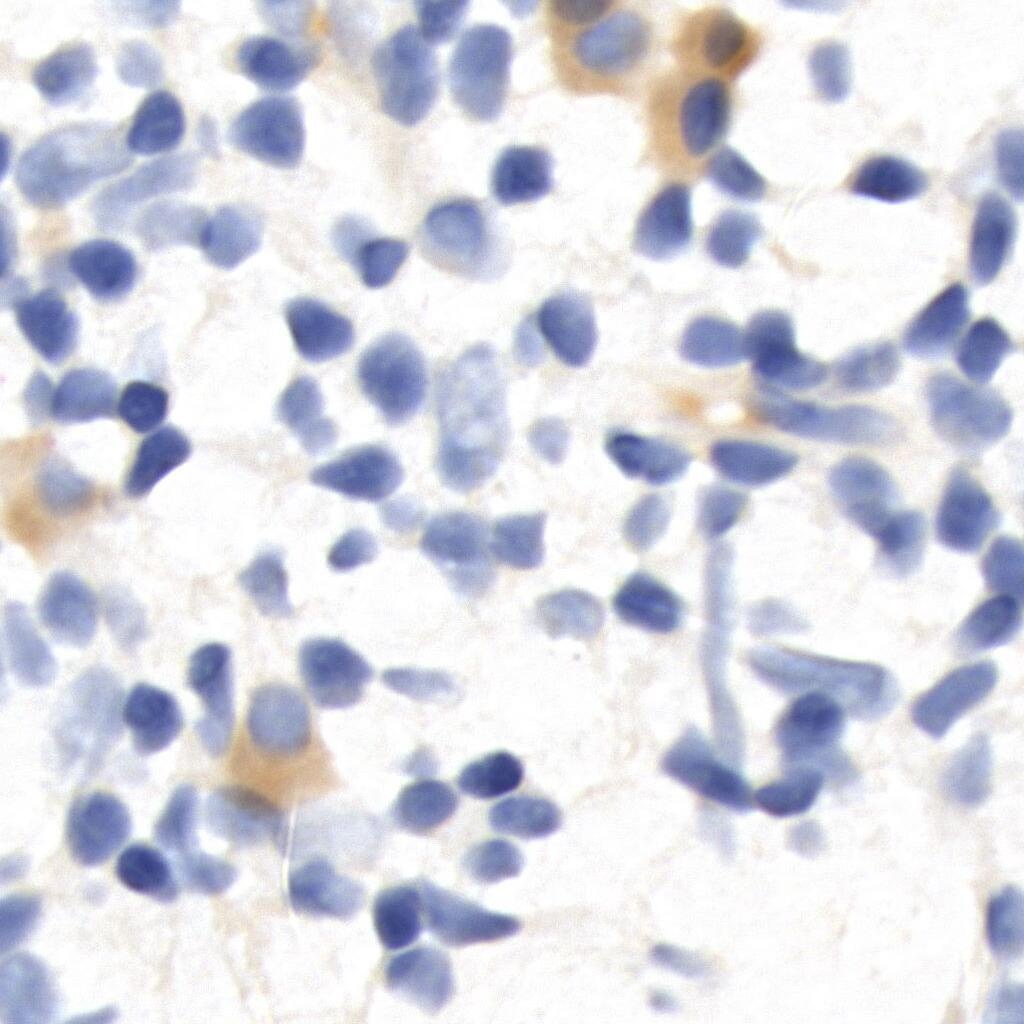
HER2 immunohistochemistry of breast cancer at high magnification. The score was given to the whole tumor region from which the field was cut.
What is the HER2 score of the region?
HER2 score of the region: 0, negative.